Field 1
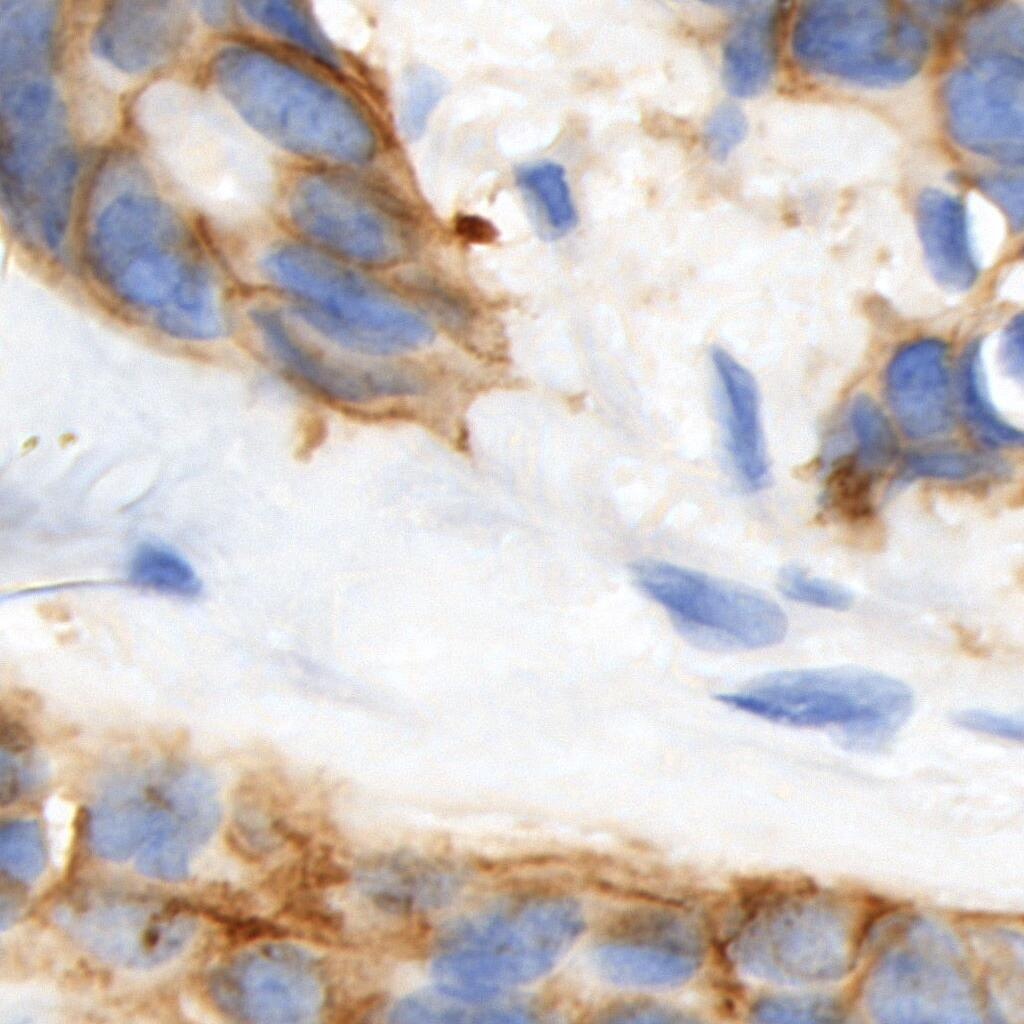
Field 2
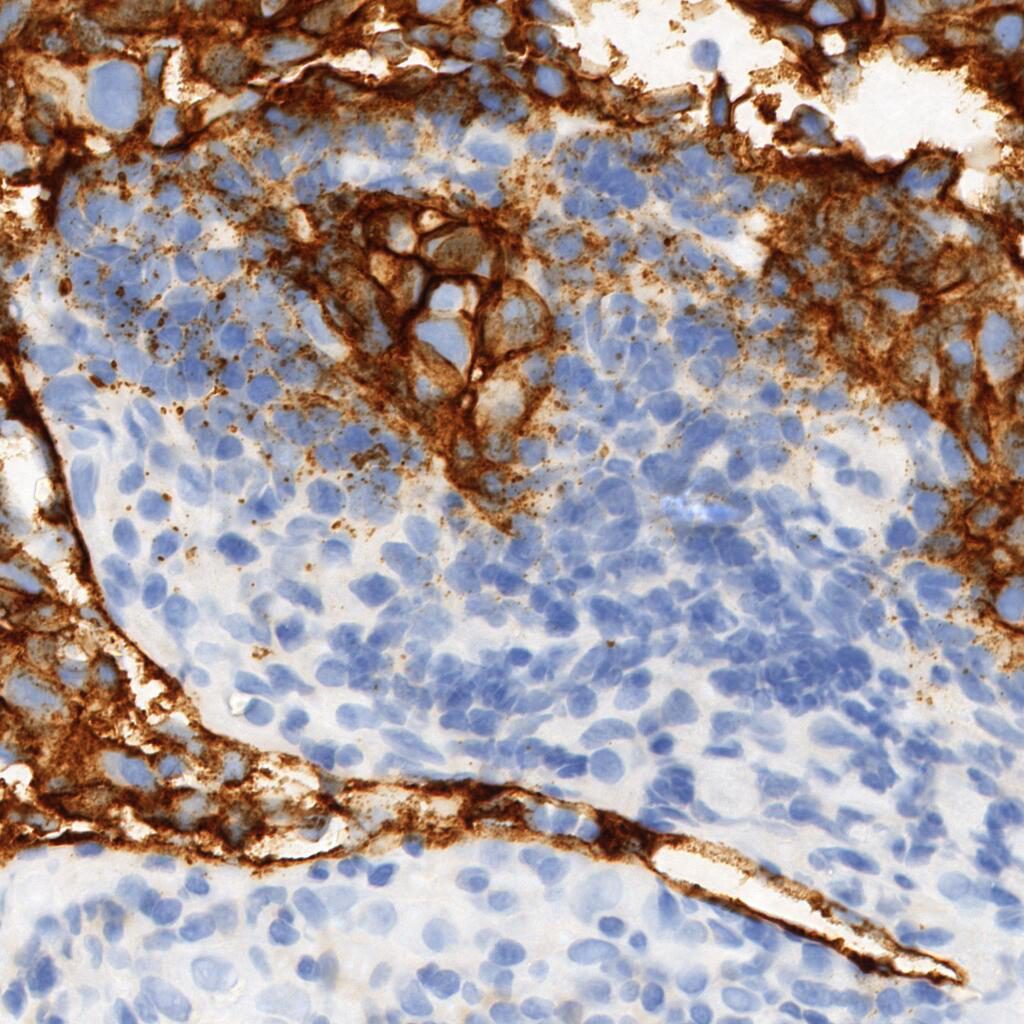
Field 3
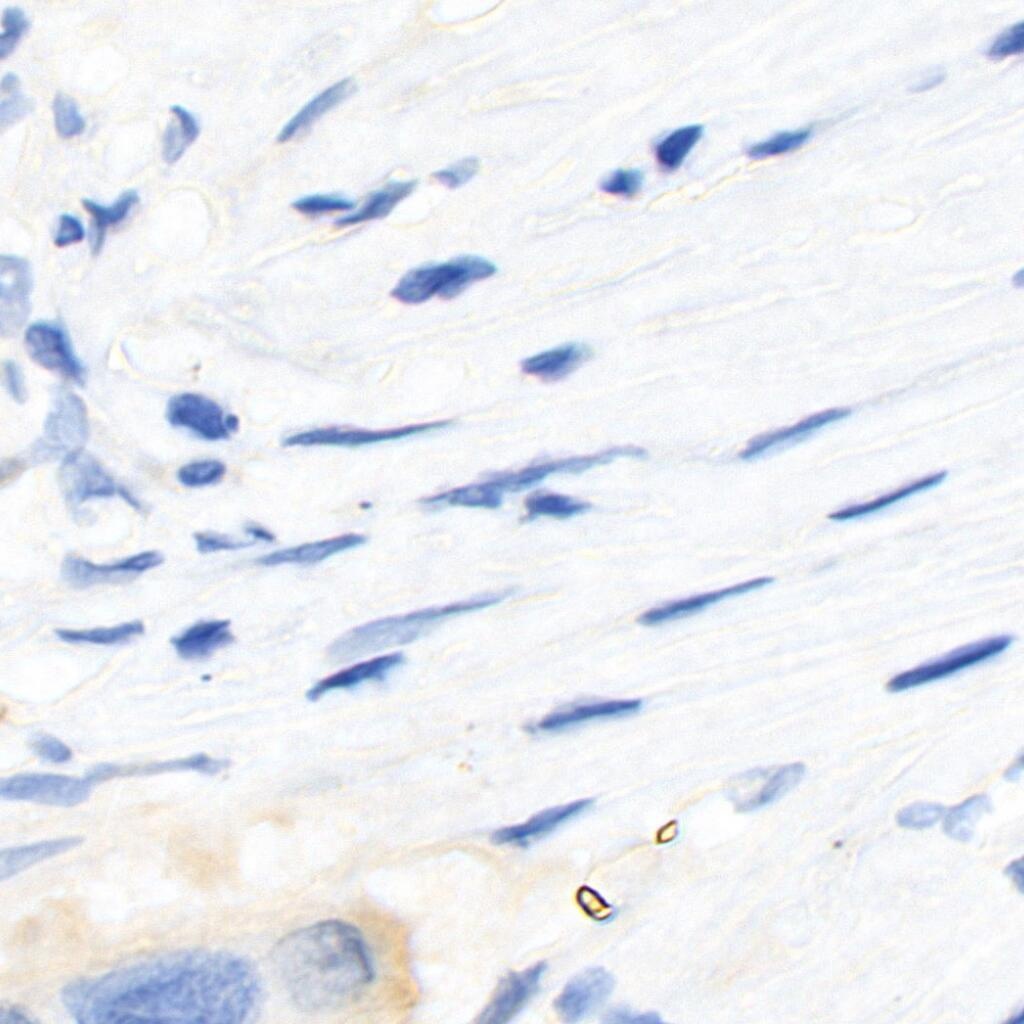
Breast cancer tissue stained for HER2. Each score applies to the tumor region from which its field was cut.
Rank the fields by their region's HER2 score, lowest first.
Field 3 (0), Field 1 (2+), Field 2 (3+).
Field 1: equivocal.
Field 2: positive.
Field 3: negative.